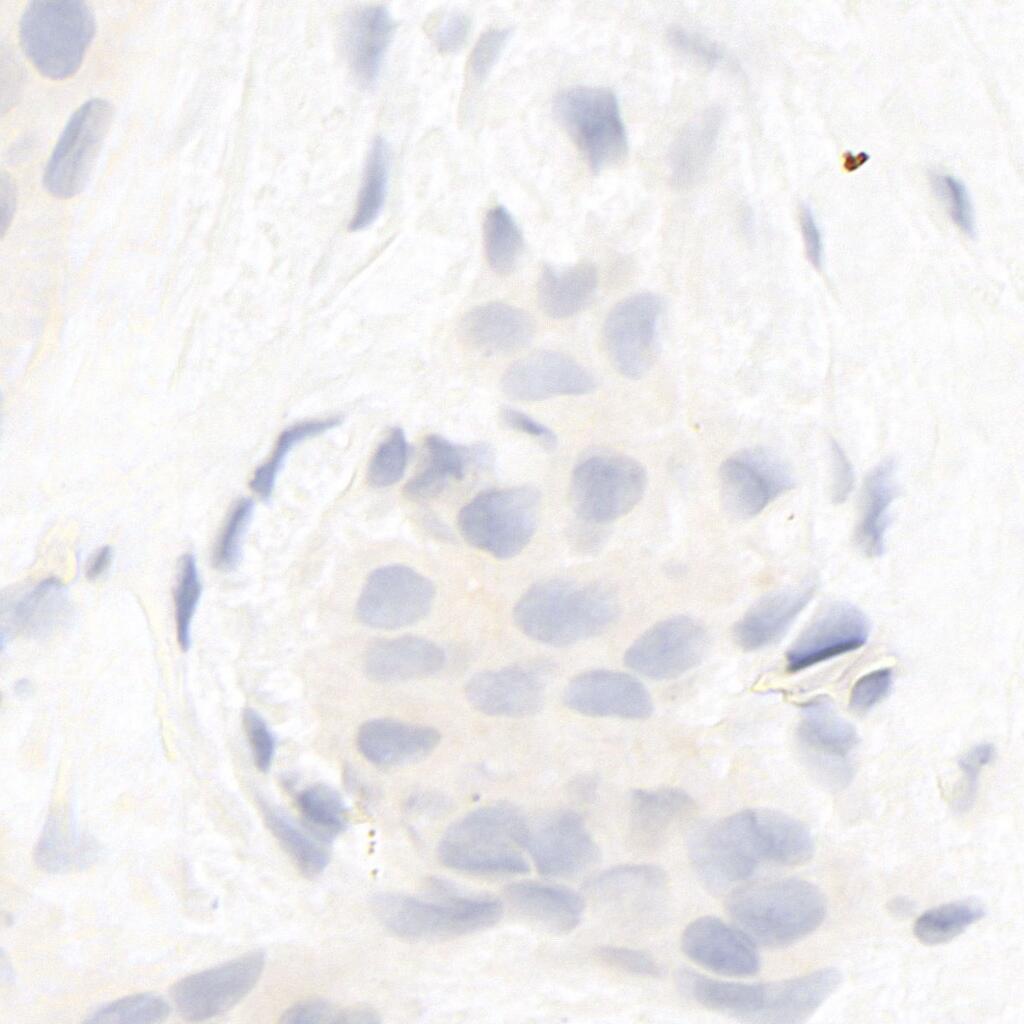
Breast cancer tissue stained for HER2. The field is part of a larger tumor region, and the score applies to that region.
{"region_her2_score": "0", "interpretation": "negative"}